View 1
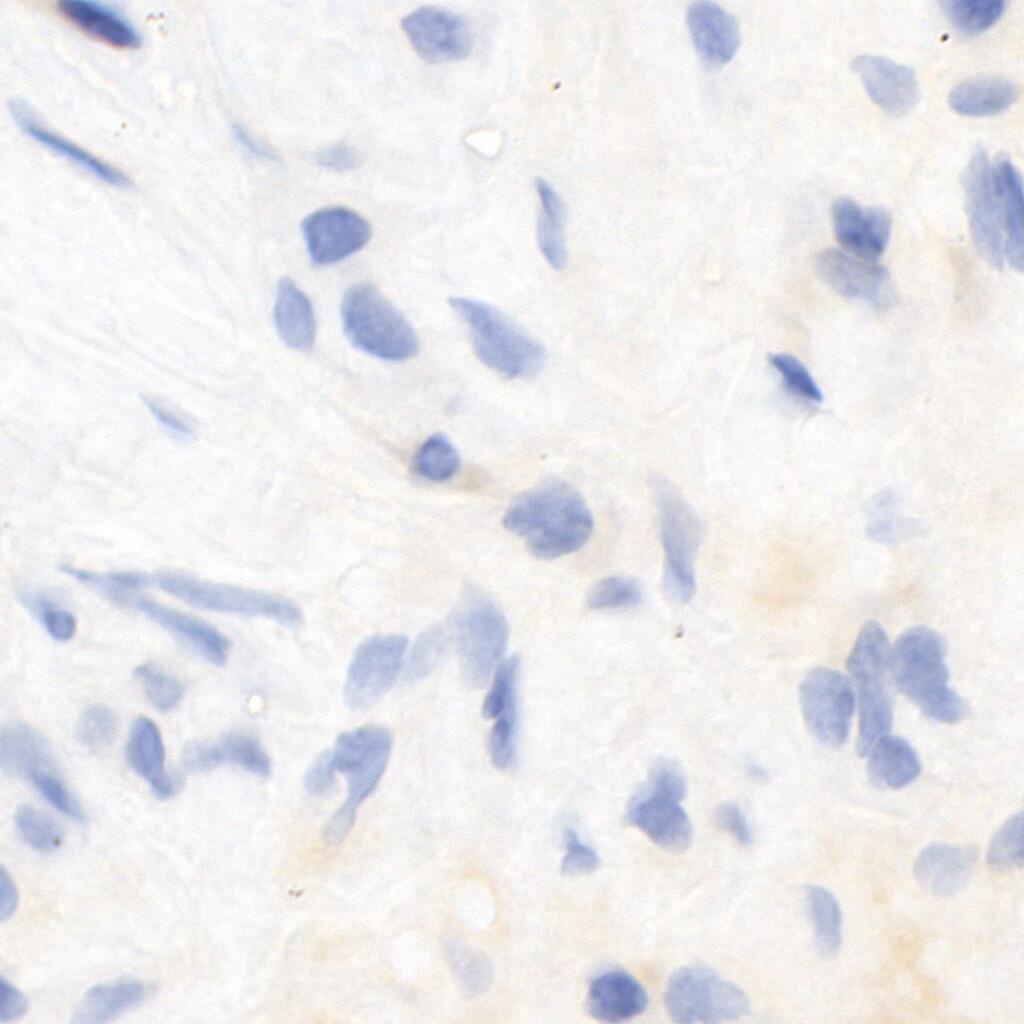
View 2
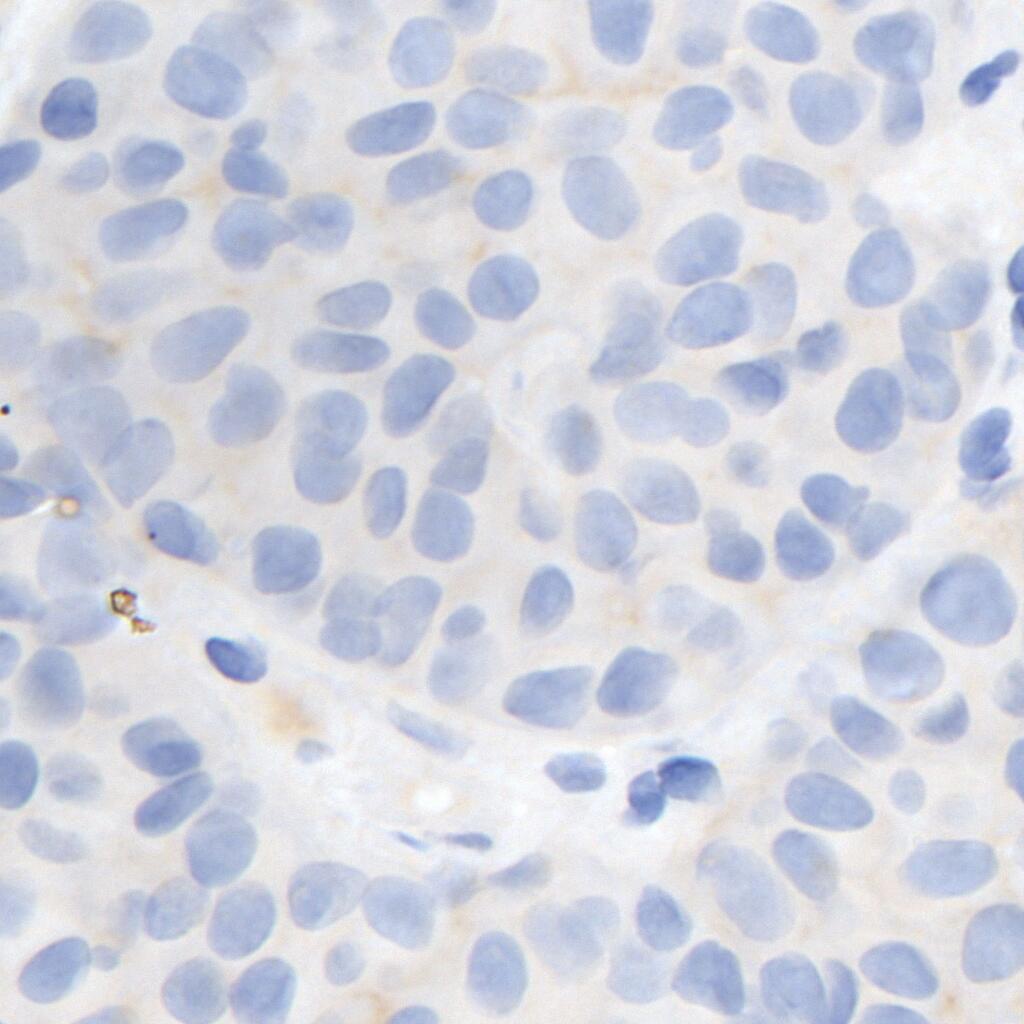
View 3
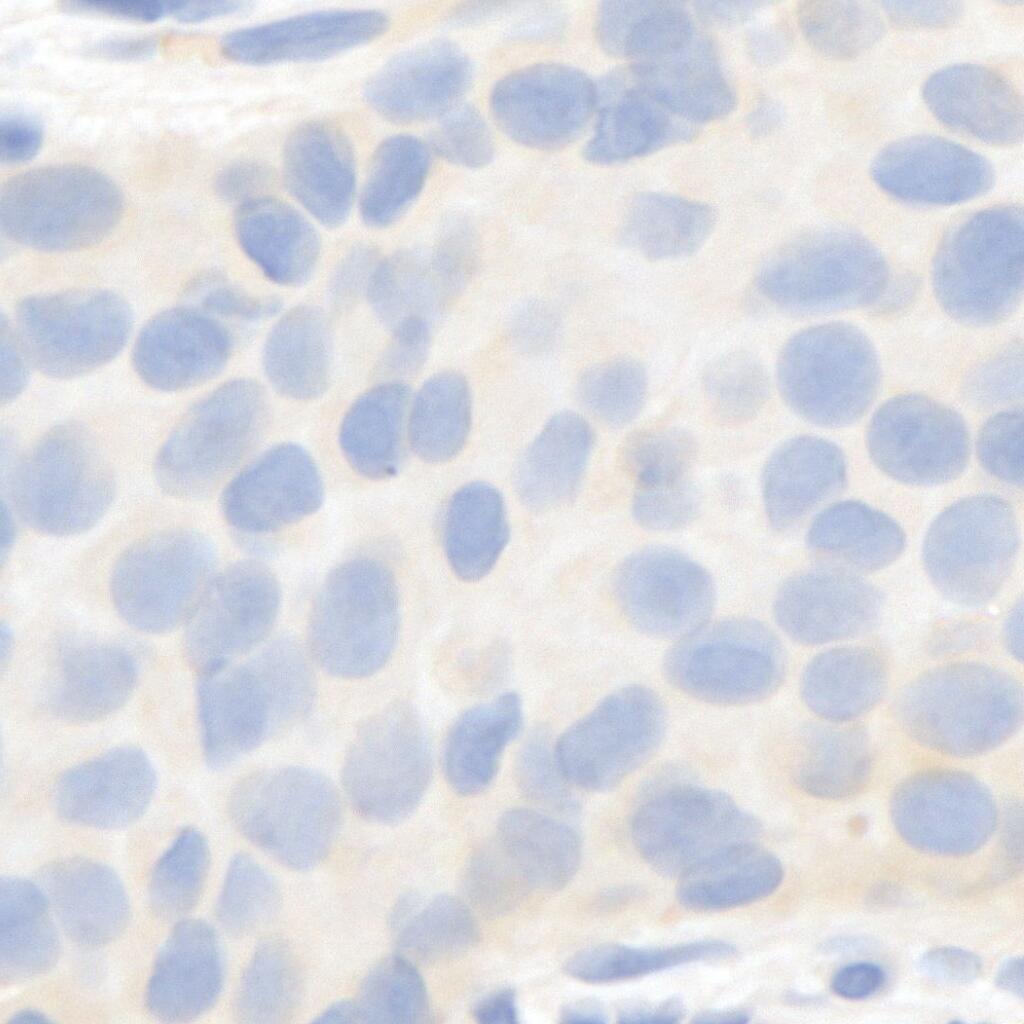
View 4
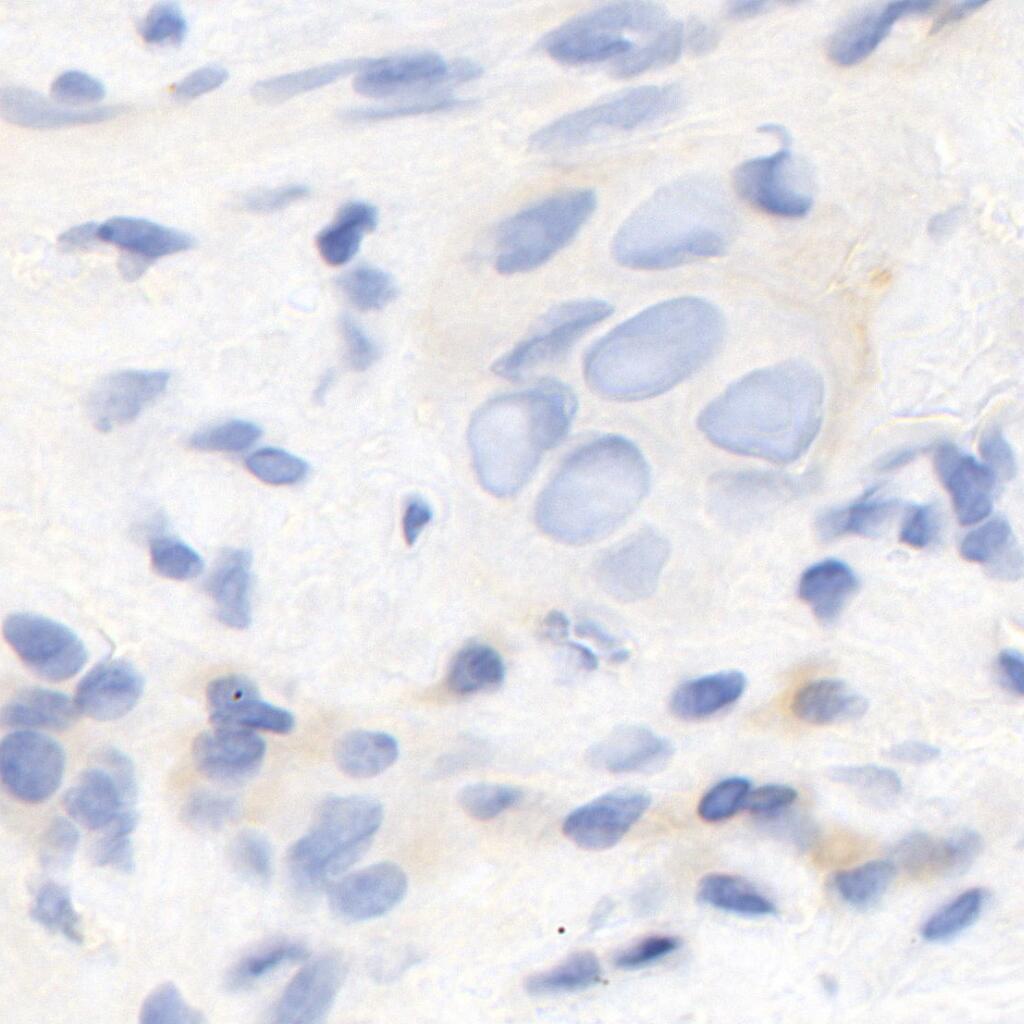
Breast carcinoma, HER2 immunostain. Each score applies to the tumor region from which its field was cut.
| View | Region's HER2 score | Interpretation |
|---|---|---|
| 1 | 0 | negative |
| 2 | 0 | negative |
| 3 | 0 | negative |
| 4 | 0 | negative |